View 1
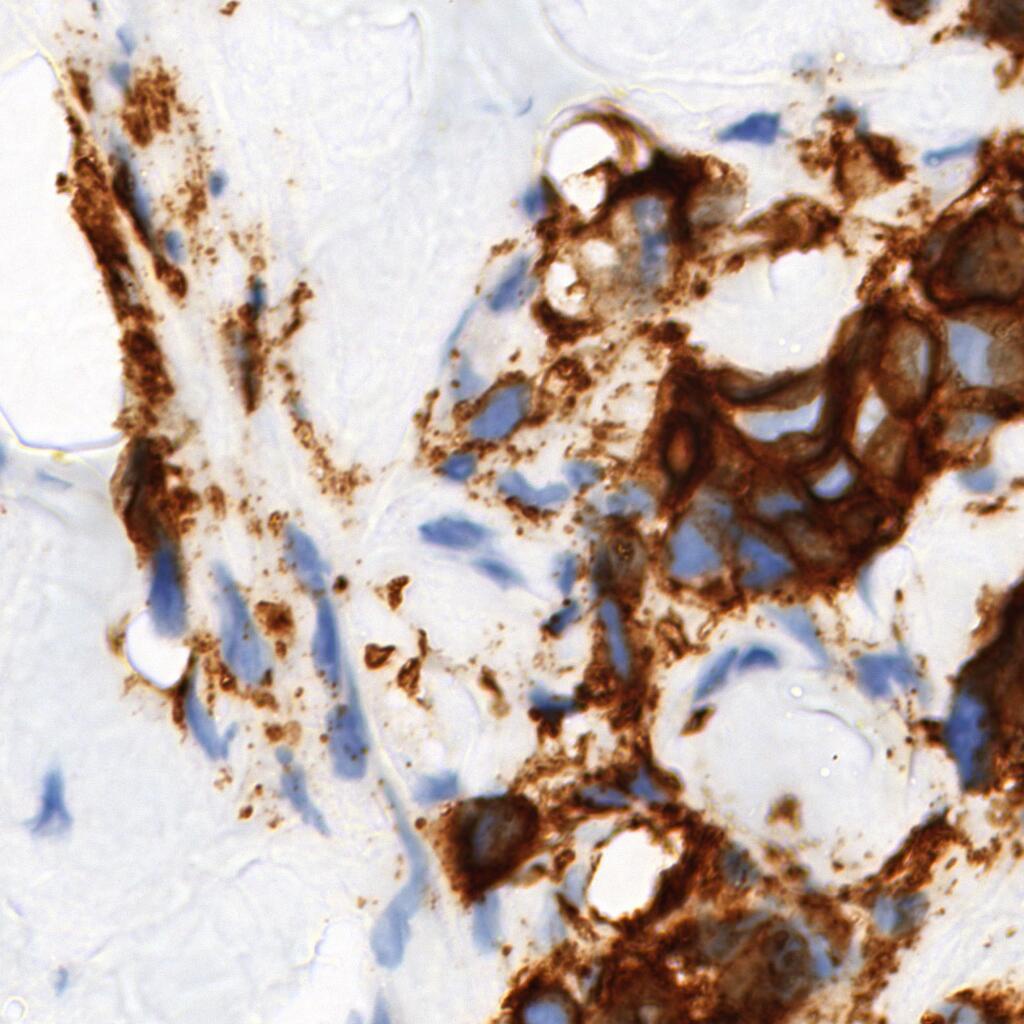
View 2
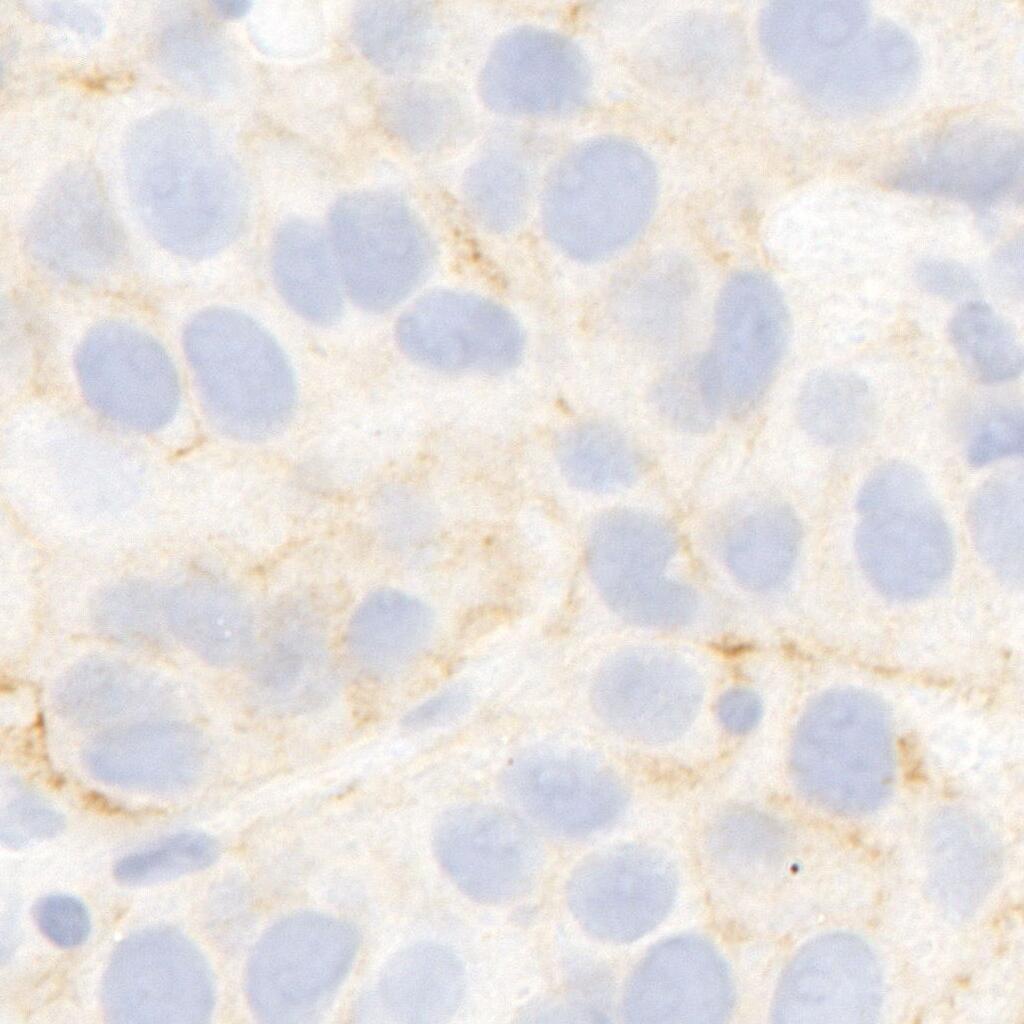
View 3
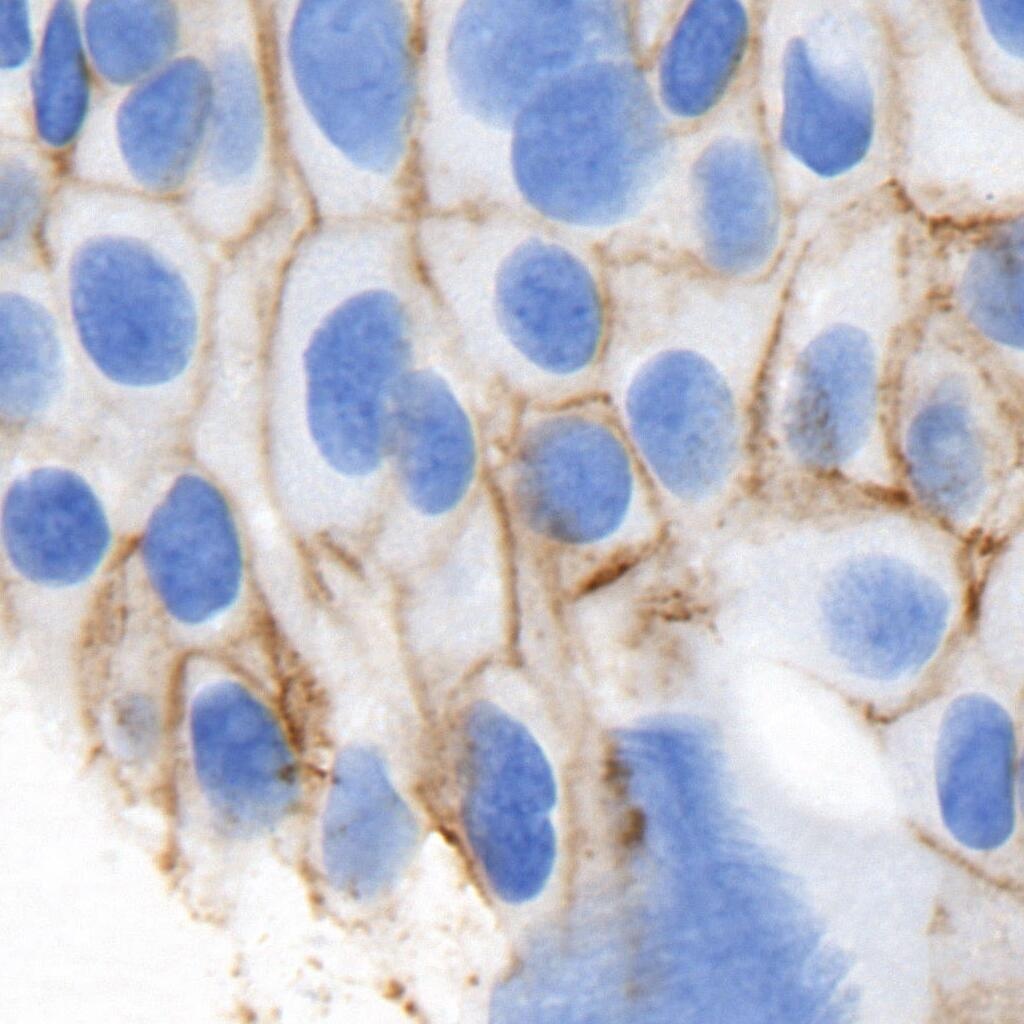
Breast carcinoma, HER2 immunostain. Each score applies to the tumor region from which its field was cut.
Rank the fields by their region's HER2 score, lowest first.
View 2 (1+), View 3 (2+), View 1 (3+).
View 1: positive.
View 2: negative.
View 3: equivocal.